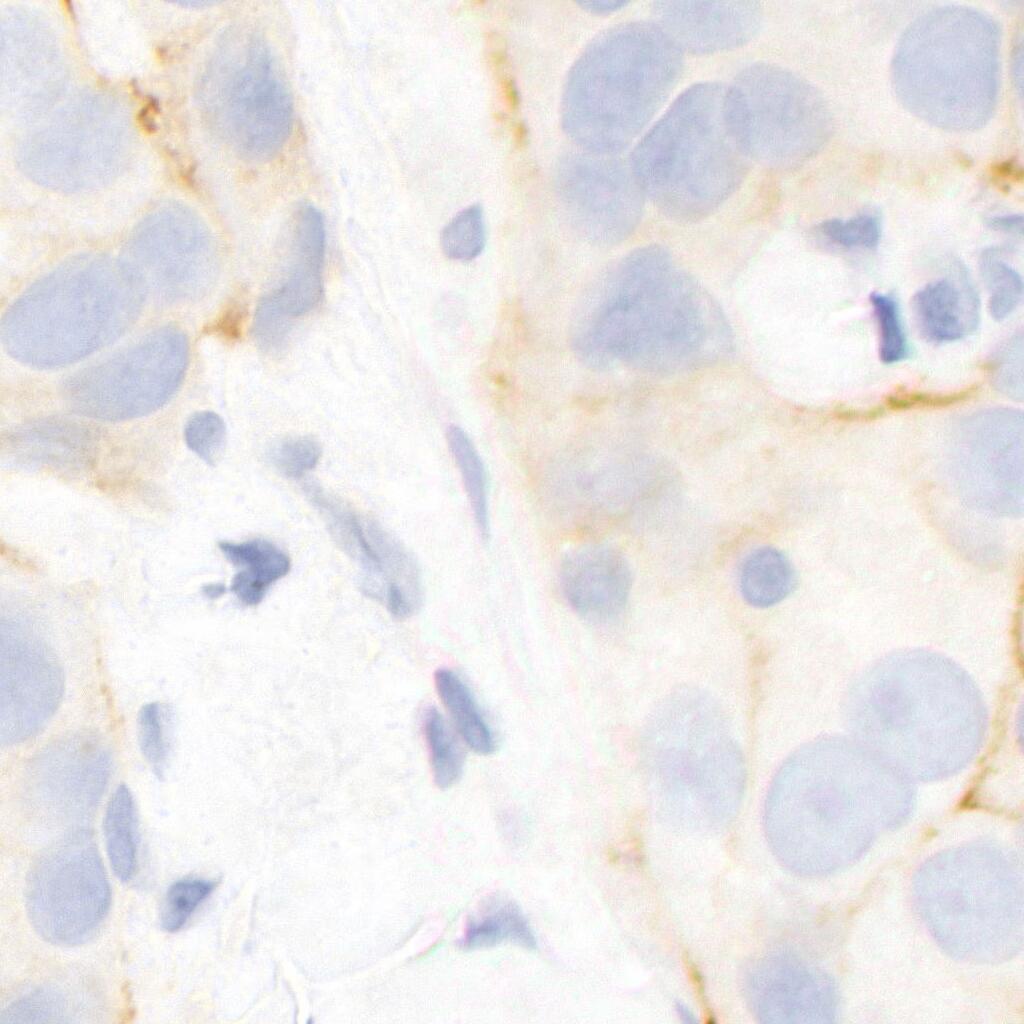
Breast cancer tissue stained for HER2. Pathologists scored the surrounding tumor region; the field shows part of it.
IHC score of the tumor region: 1+, negative. This score means faint or weak, incomplete membrane staining. One field does not decide a patient's score, which is read over all tumor cells in the specimen.